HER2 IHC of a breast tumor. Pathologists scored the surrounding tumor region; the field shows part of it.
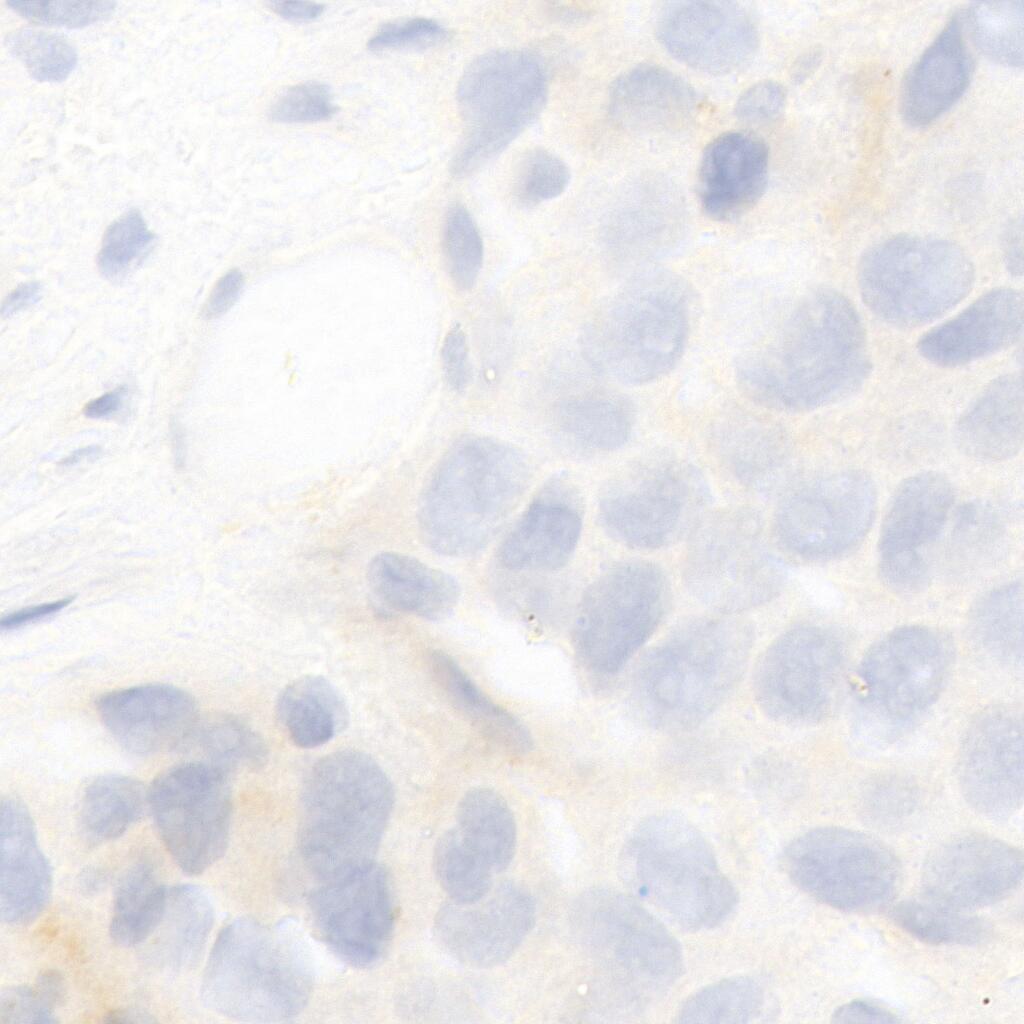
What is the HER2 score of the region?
HER2 score of the region: 0, negative.